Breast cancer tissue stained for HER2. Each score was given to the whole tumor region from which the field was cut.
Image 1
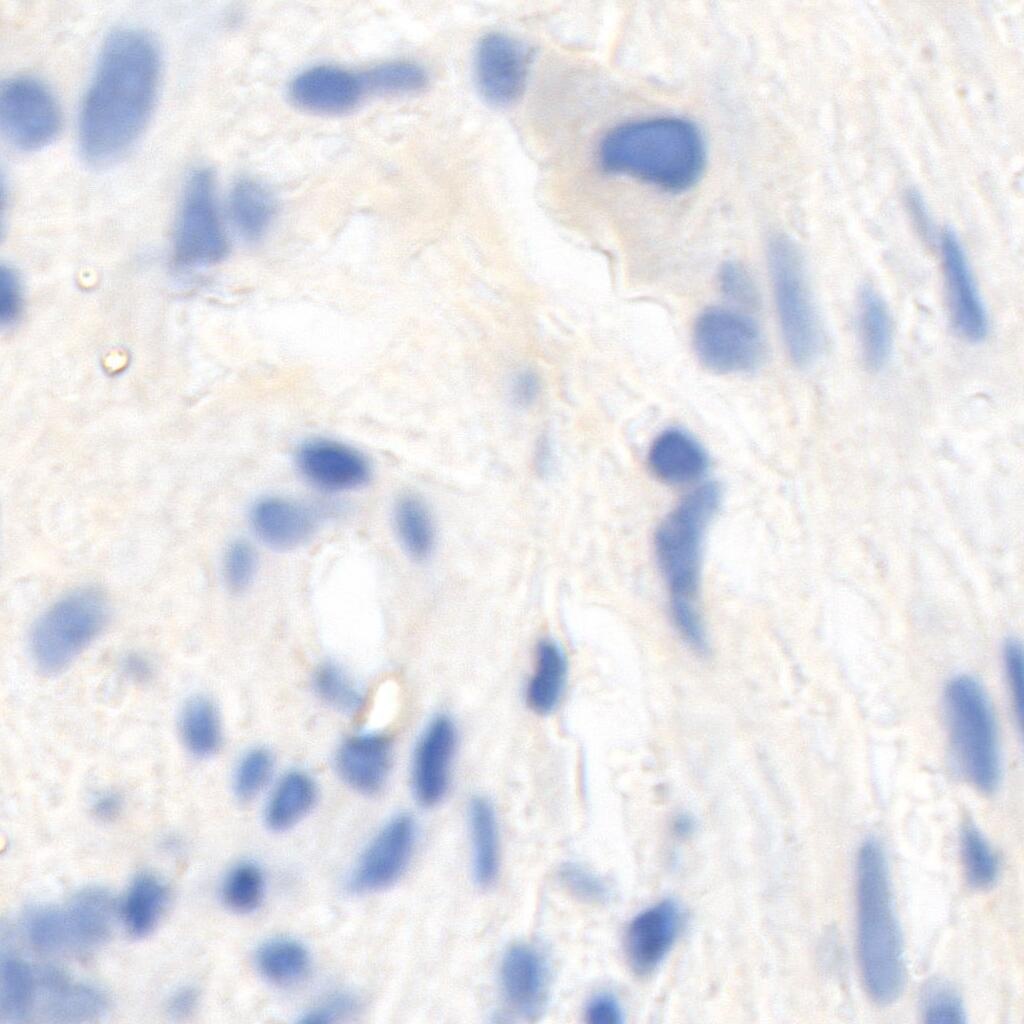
HER2 score of the region: 0, negative.
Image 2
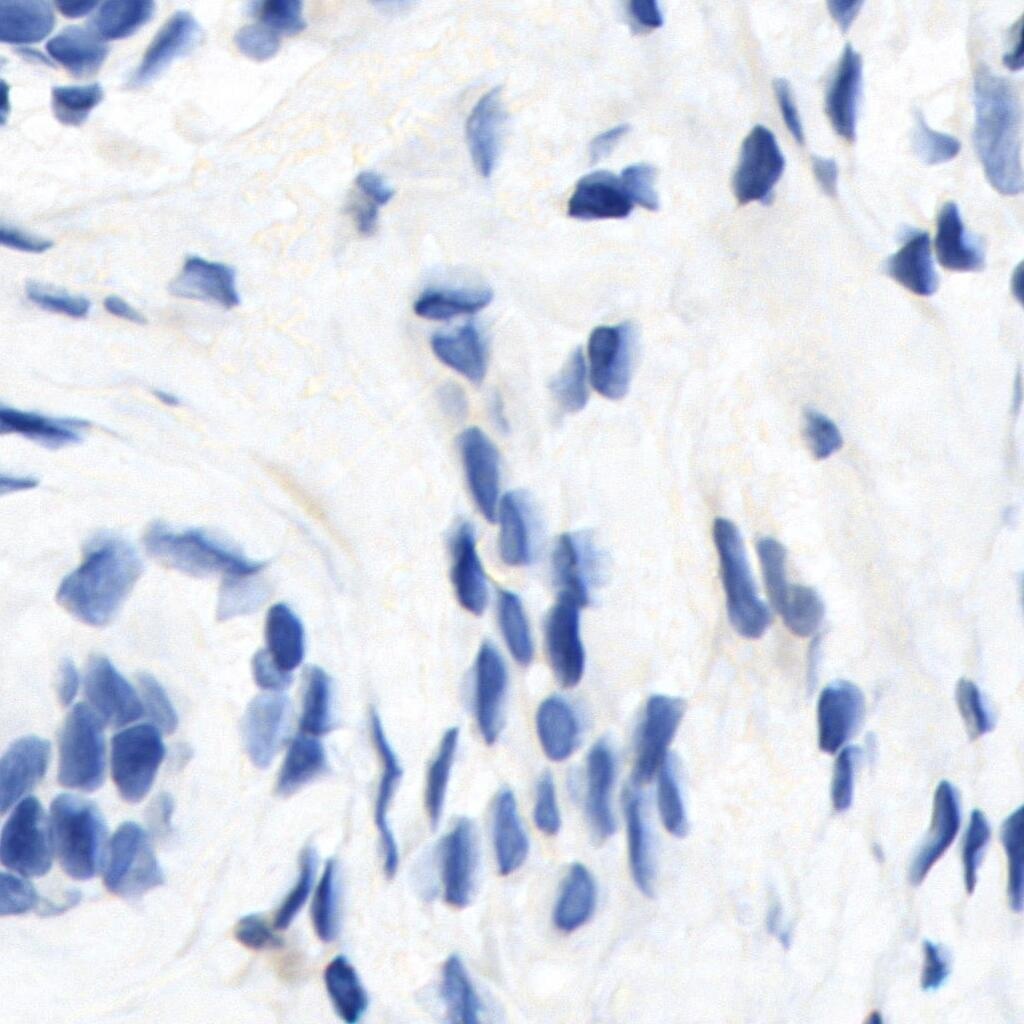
HER2 score of the region: 0 (negative).